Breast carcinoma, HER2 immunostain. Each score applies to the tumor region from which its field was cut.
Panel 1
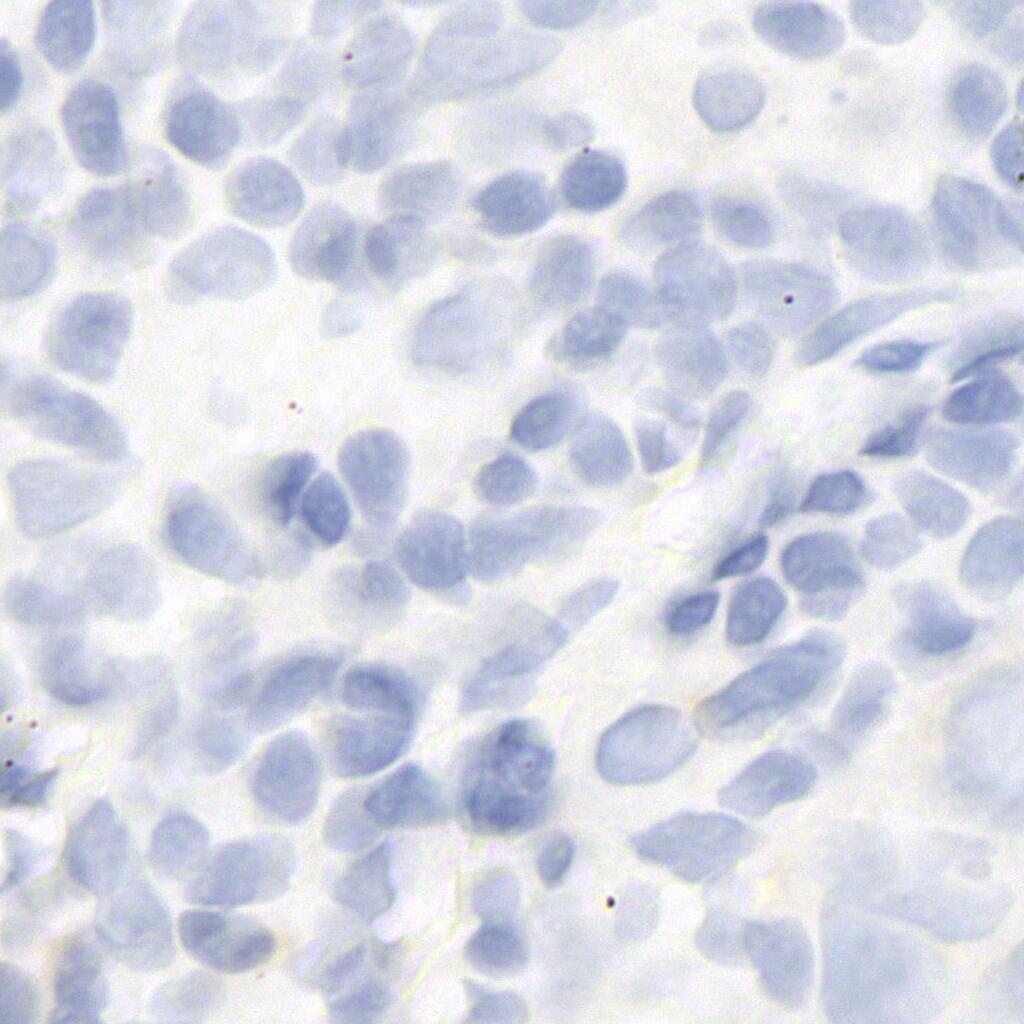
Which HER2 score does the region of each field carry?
Region's HER2 IHC score: 0 (negative). One field does not decide a patient's score, which is read over all tumor cells in the specimen.
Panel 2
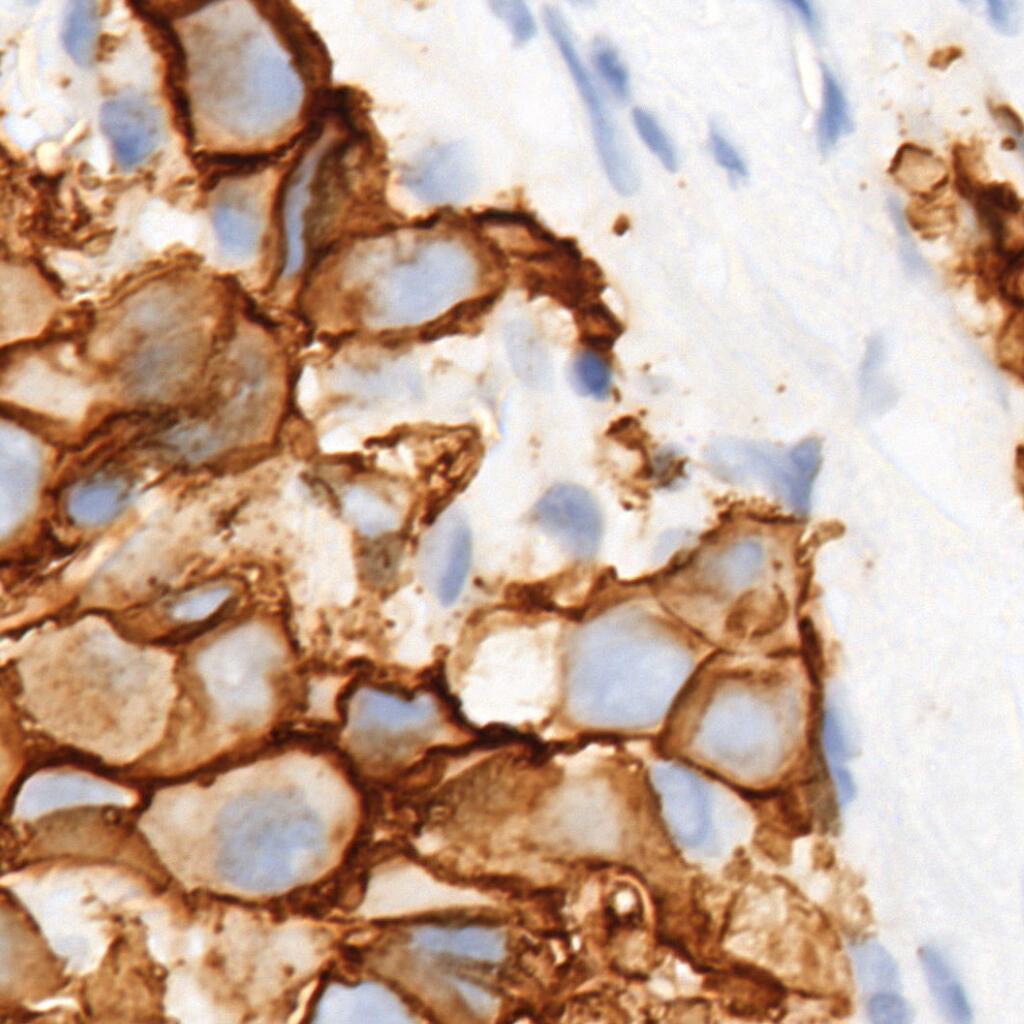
The region is positive for HER2 by immunohistochemistry (score 3+).
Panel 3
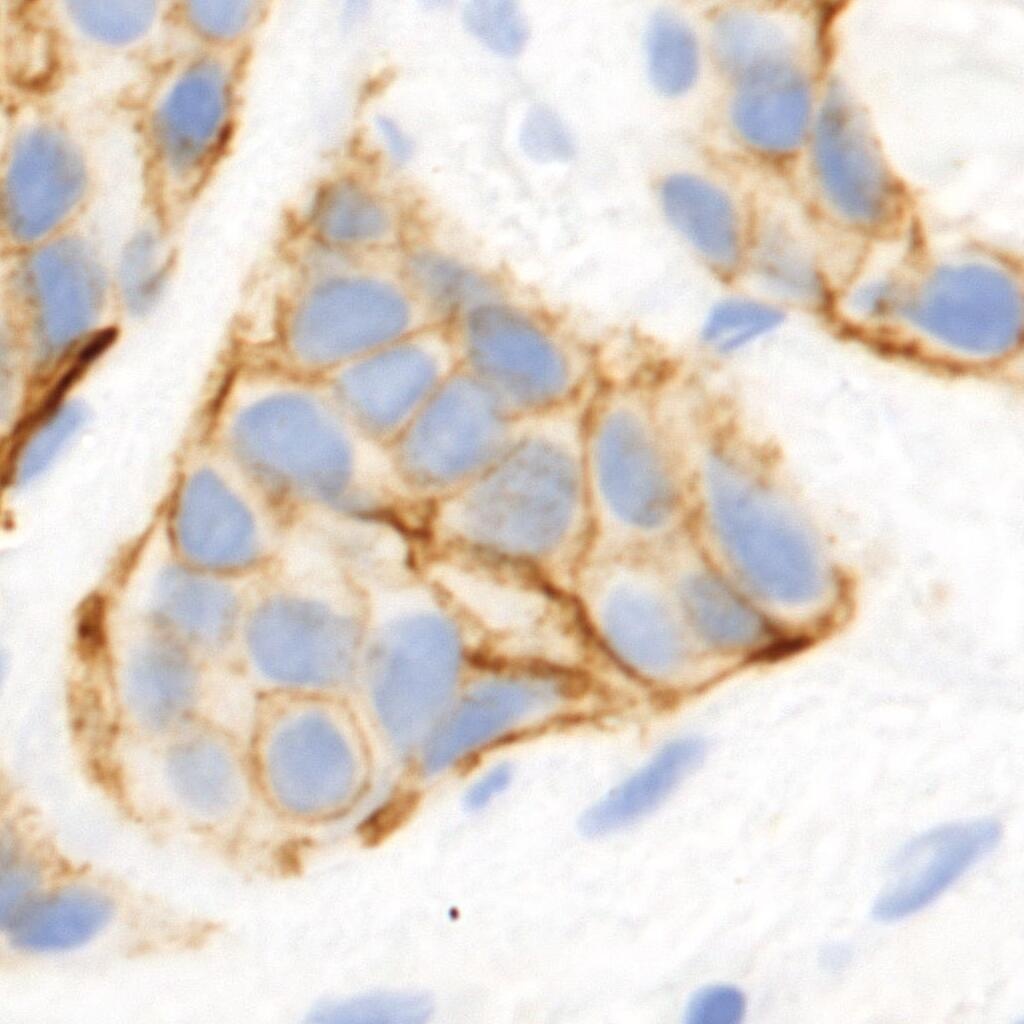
The region scores 2+, a score defined as weak to moderate complete membrane staining in more than 10% of tumor cells. The result is equivocal.